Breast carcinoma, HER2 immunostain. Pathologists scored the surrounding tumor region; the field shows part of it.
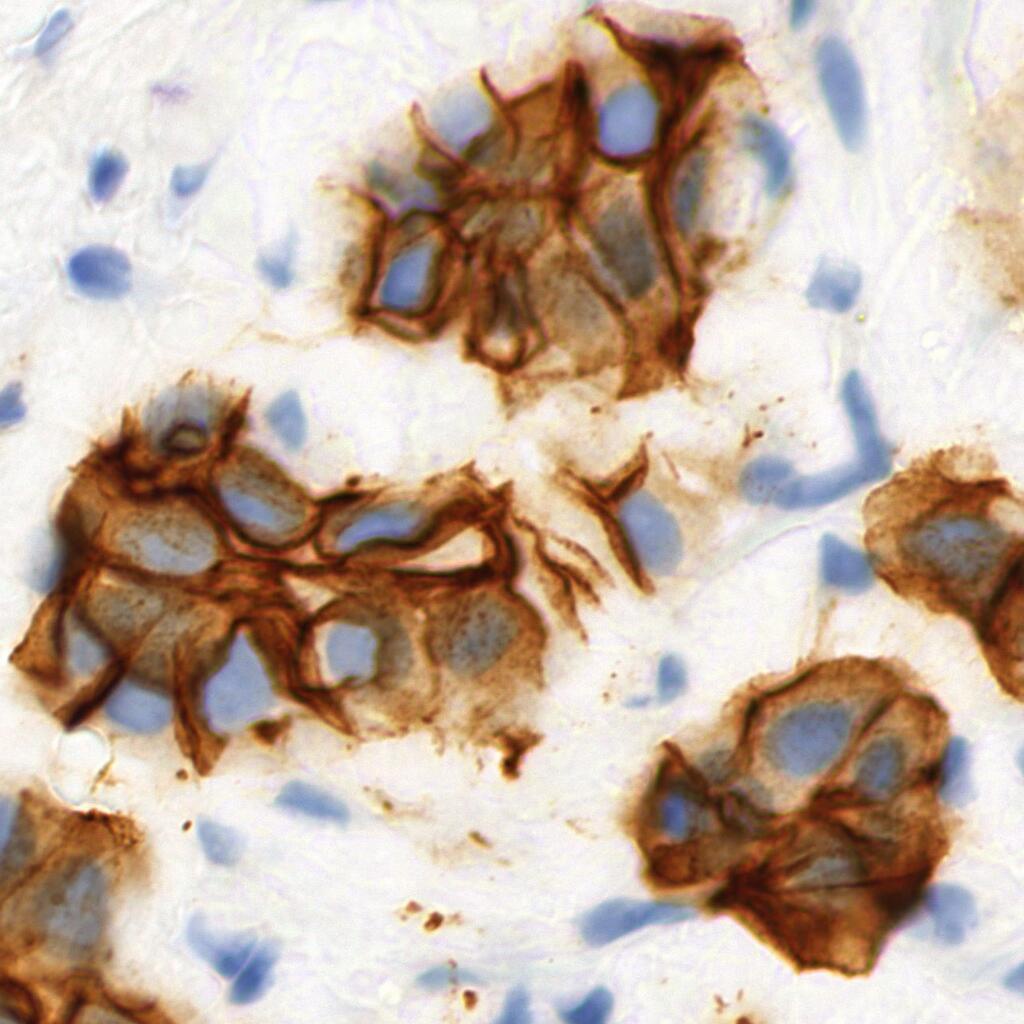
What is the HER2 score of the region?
The region is positive for HER2 by immunohistochemistry (score 3+). One field does not decide a patient's score, which is read over all tumor cells in the specimen.